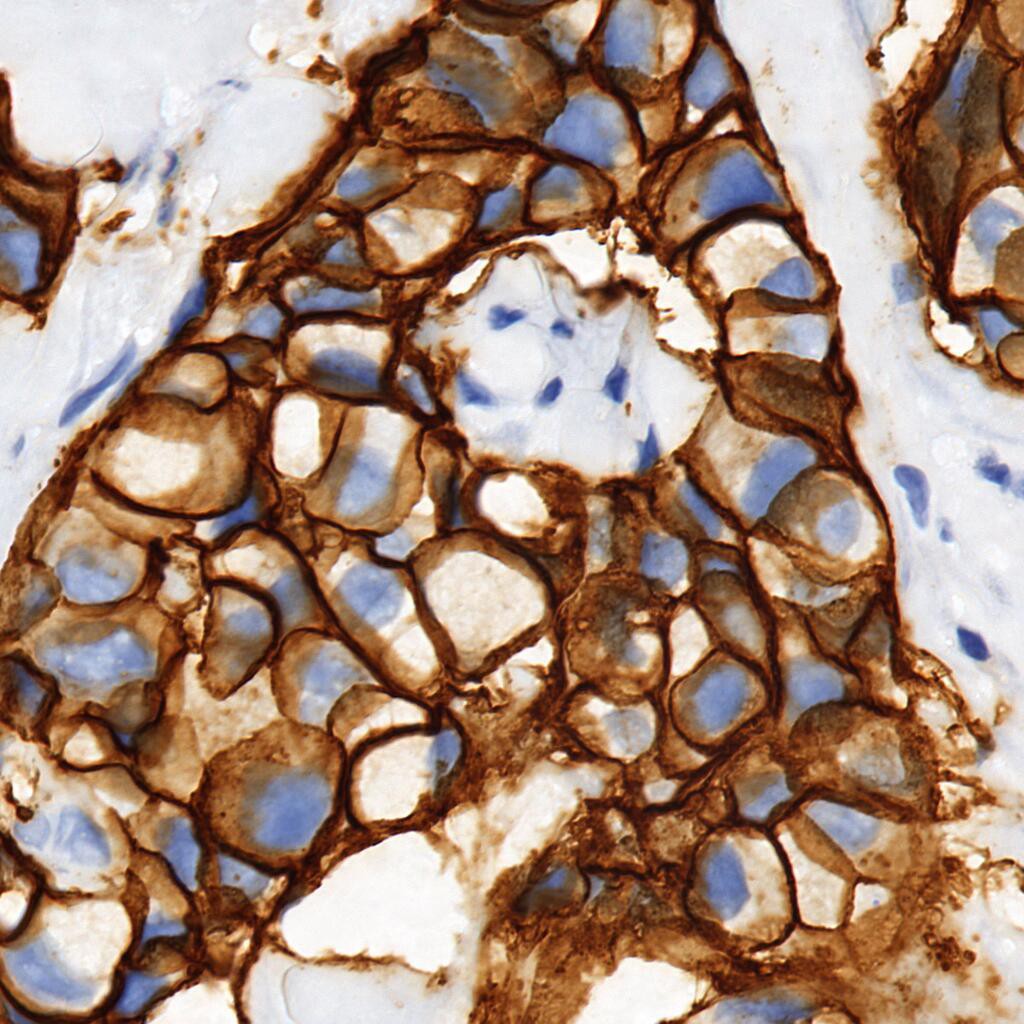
HER2 IHC of a breast tumor.
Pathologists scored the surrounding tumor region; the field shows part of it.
Region's HER2 IHC score: 3+
Interpretation: positive